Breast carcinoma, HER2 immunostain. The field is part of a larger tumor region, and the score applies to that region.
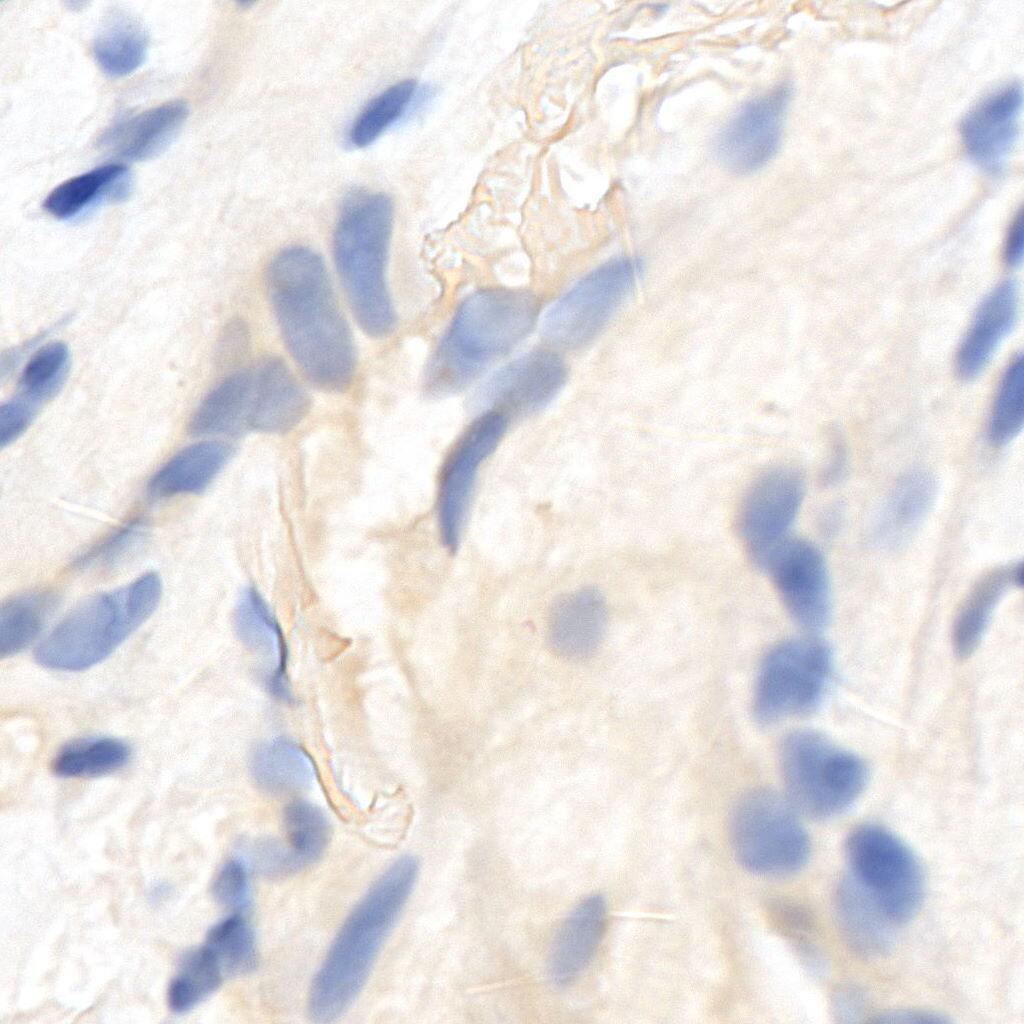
HER2 score of the region: 0
Interpretation: negative